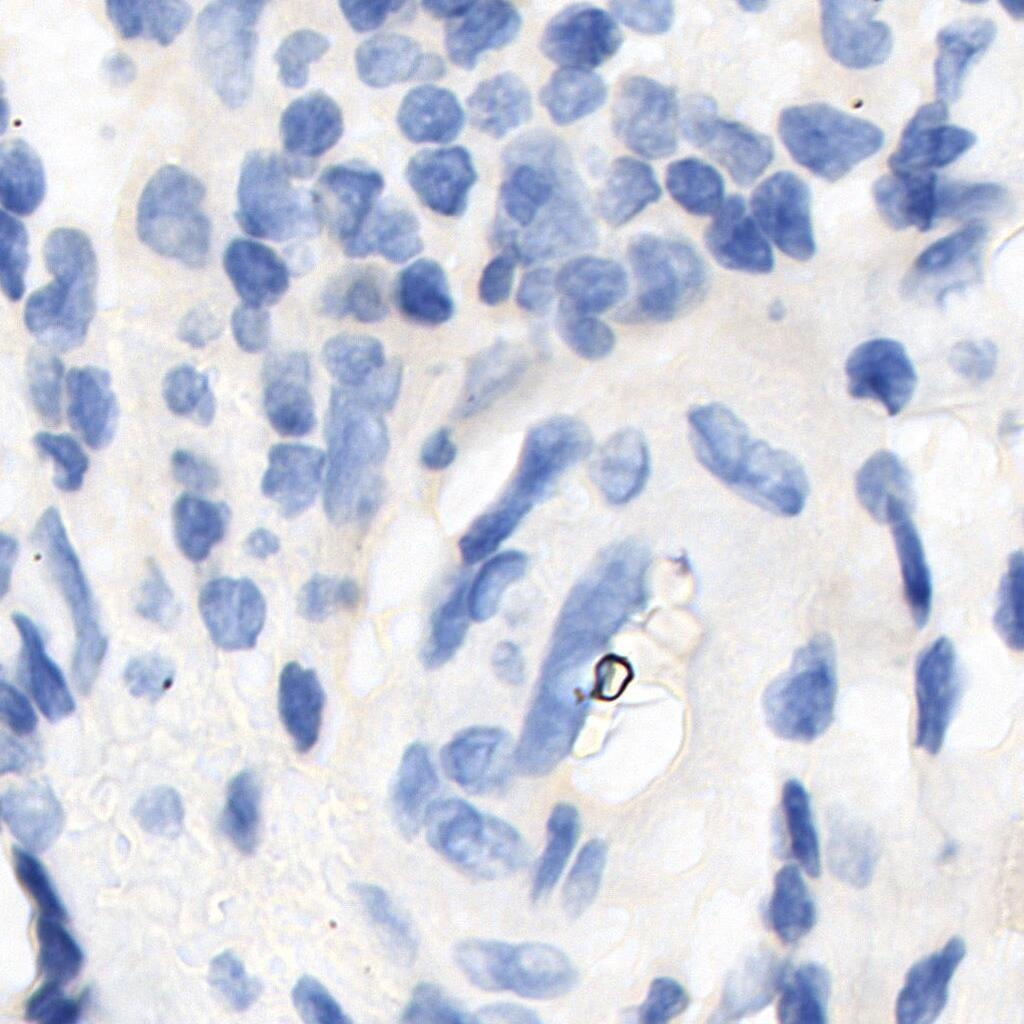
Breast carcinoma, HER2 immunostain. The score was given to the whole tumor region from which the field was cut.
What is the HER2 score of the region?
The region scores 0, which is negative.